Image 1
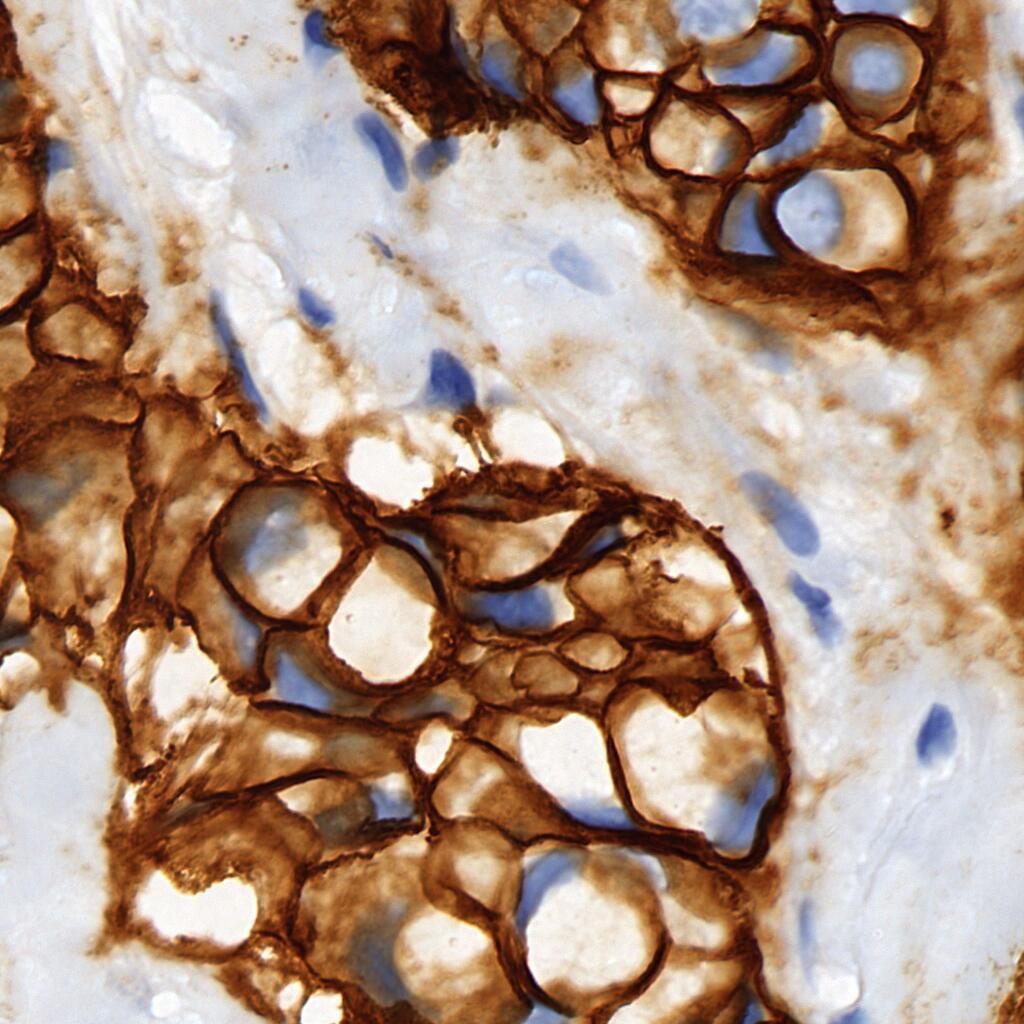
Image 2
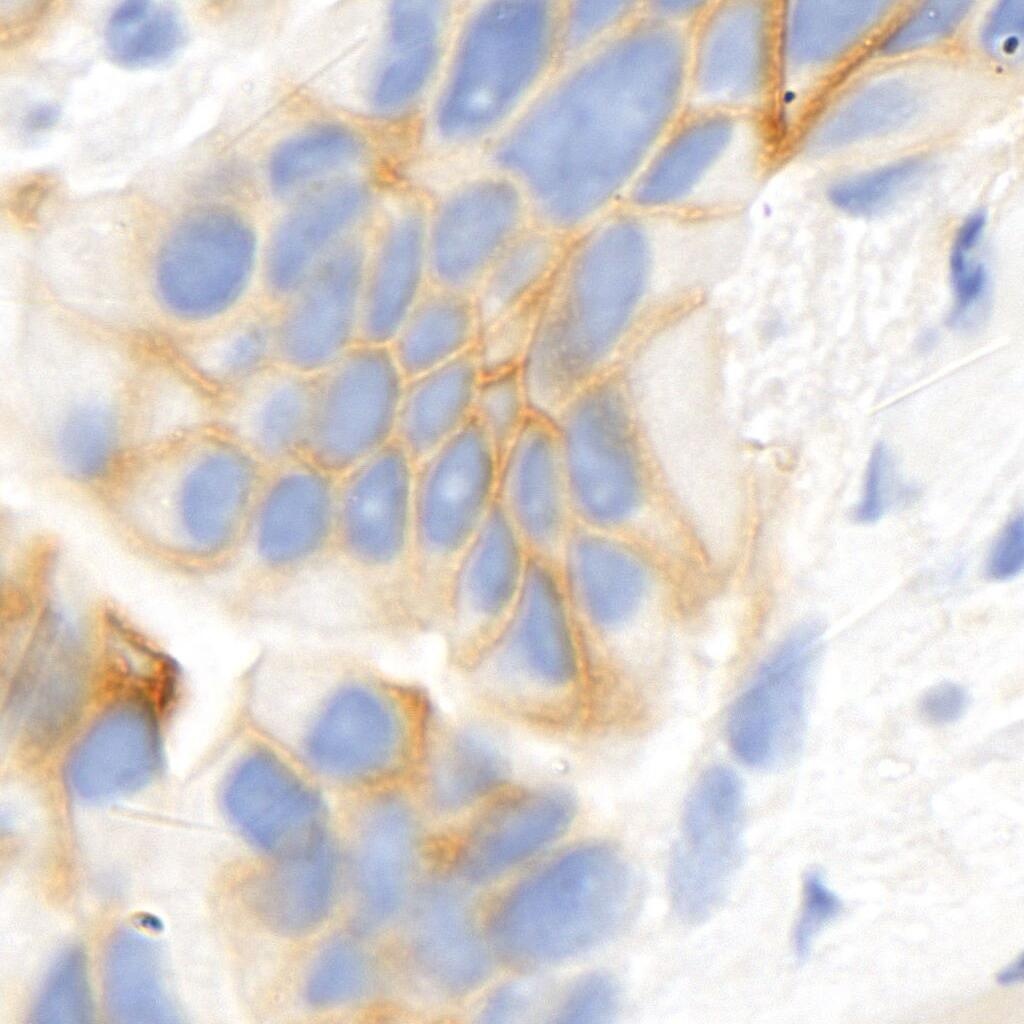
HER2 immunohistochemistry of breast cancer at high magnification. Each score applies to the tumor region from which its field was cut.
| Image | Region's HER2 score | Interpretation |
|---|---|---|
| 1 | 3+ | positive |
| 2 | 2+ | equivocal |